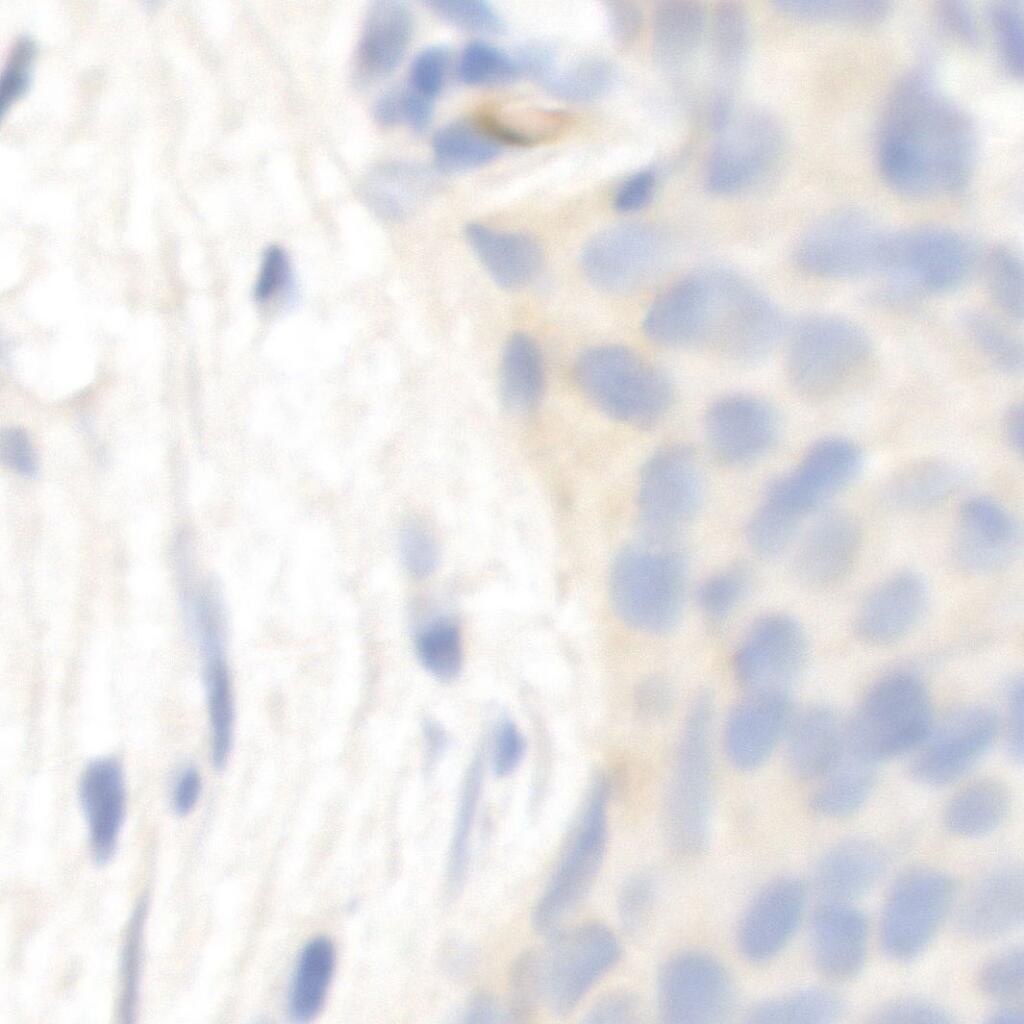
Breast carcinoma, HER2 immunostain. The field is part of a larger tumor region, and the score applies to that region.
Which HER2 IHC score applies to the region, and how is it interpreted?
The region scores 0, which is negative.